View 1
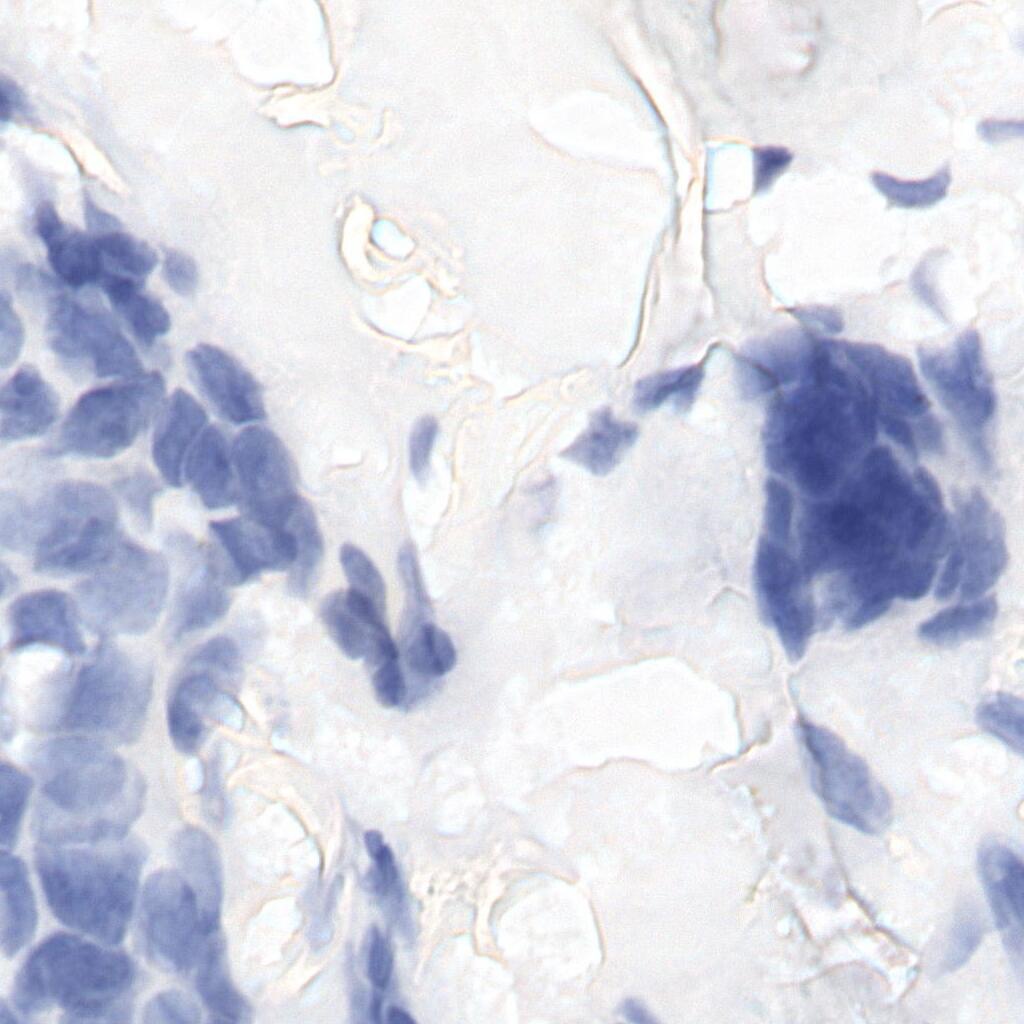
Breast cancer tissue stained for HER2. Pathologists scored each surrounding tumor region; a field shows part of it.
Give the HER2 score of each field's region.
IHC score of the tumor region: 0 (negative).
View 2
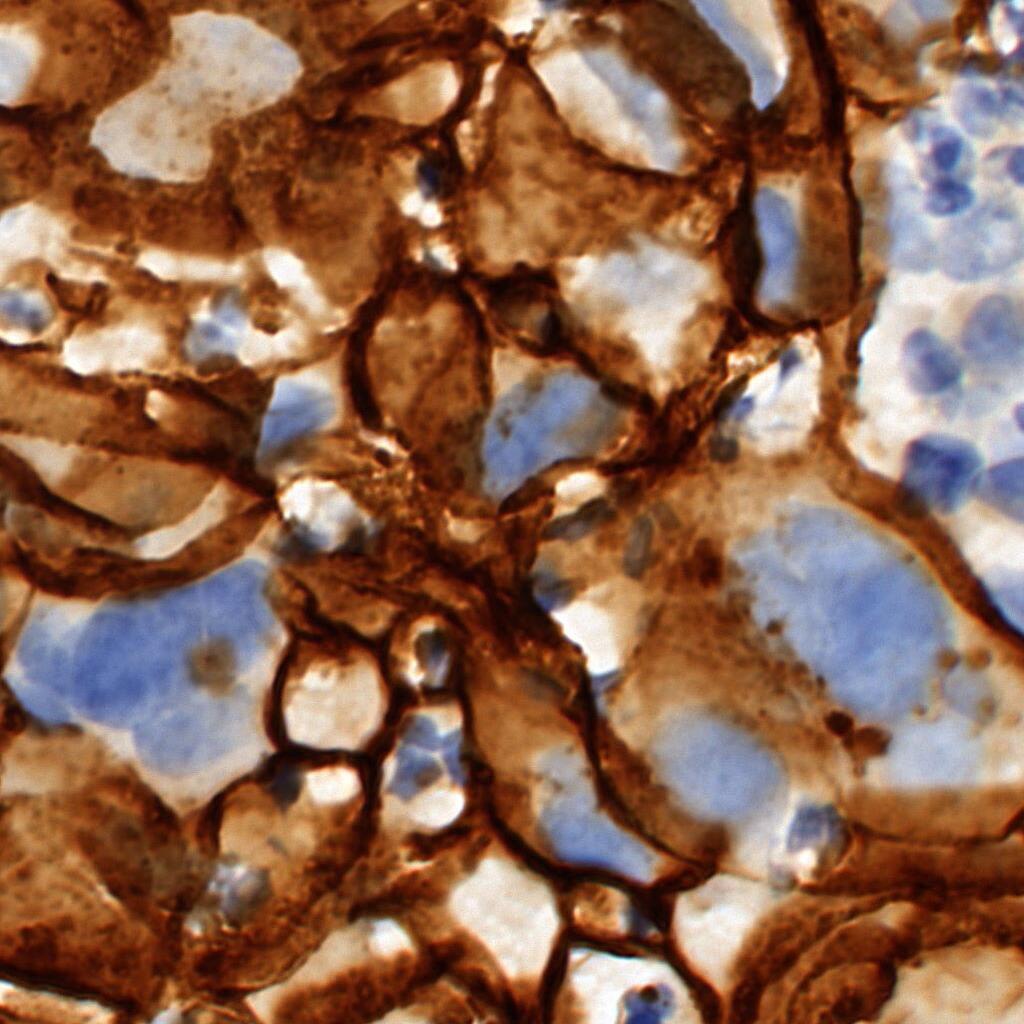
HER2 score of the region: 3+, positive.